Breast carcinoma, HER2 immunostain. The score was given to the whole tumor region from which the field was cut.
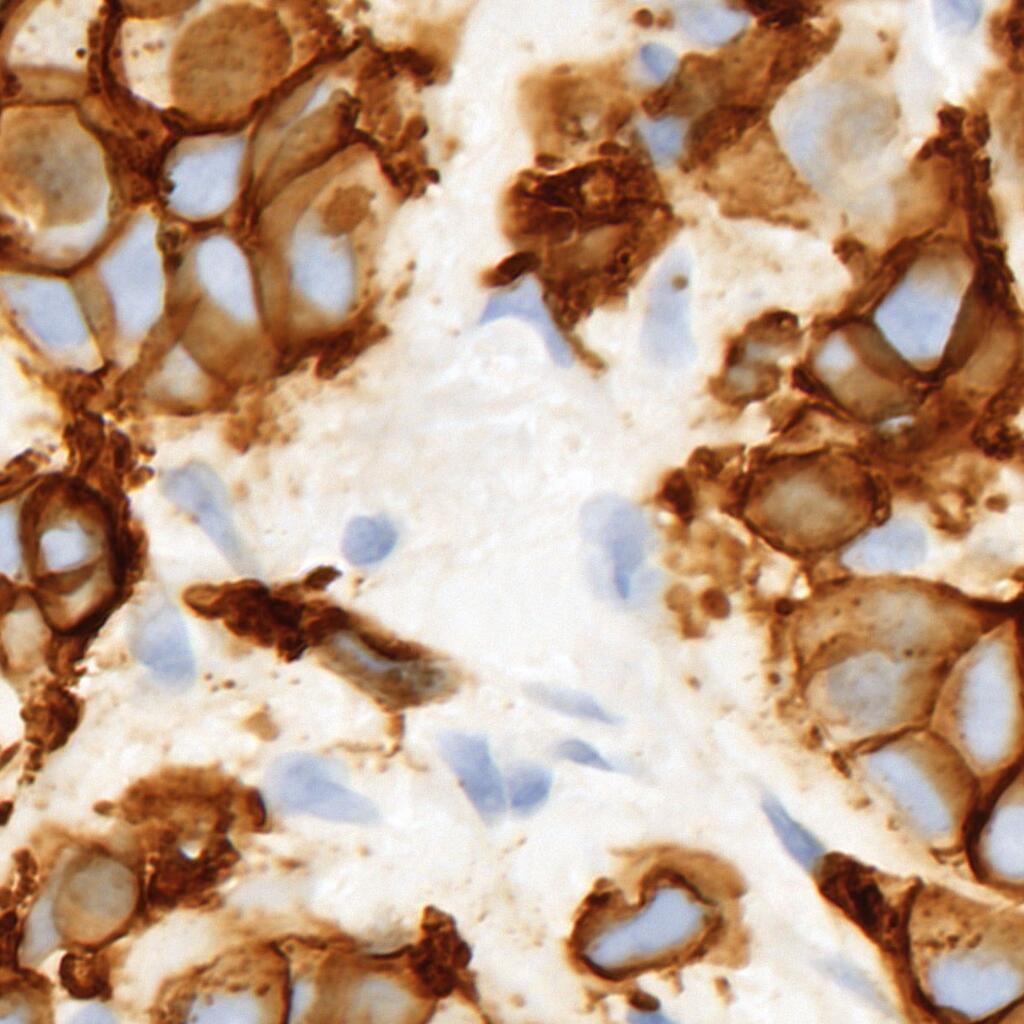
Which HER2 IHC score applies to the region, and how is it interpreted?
HER2 score of the region: 3+ (positive).